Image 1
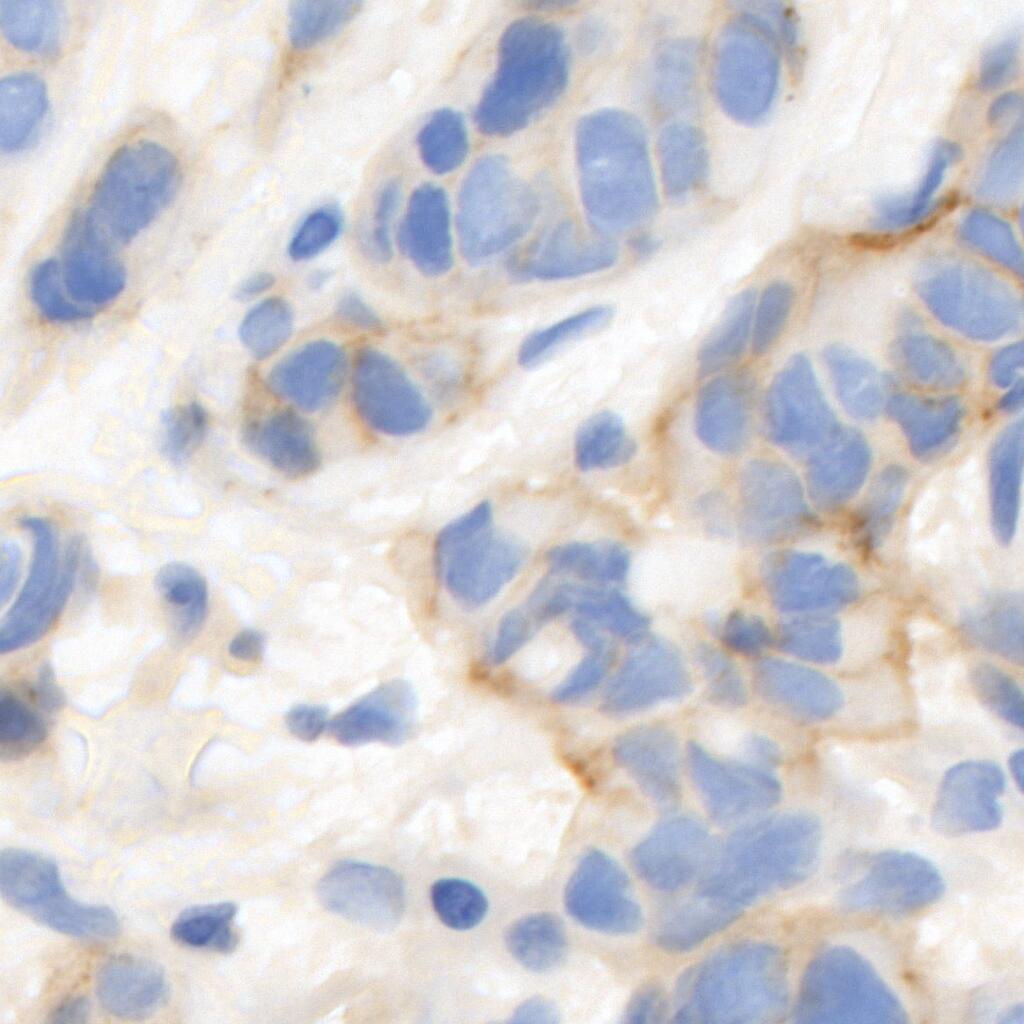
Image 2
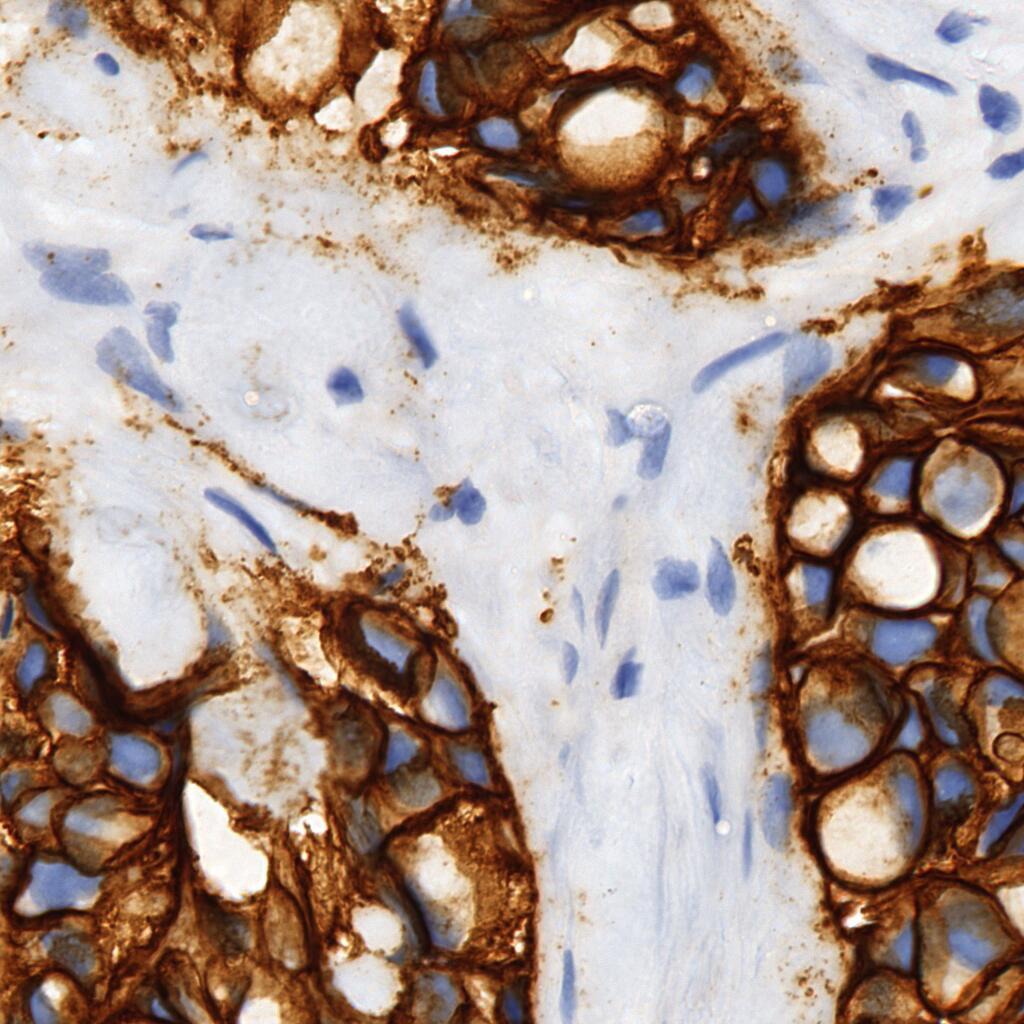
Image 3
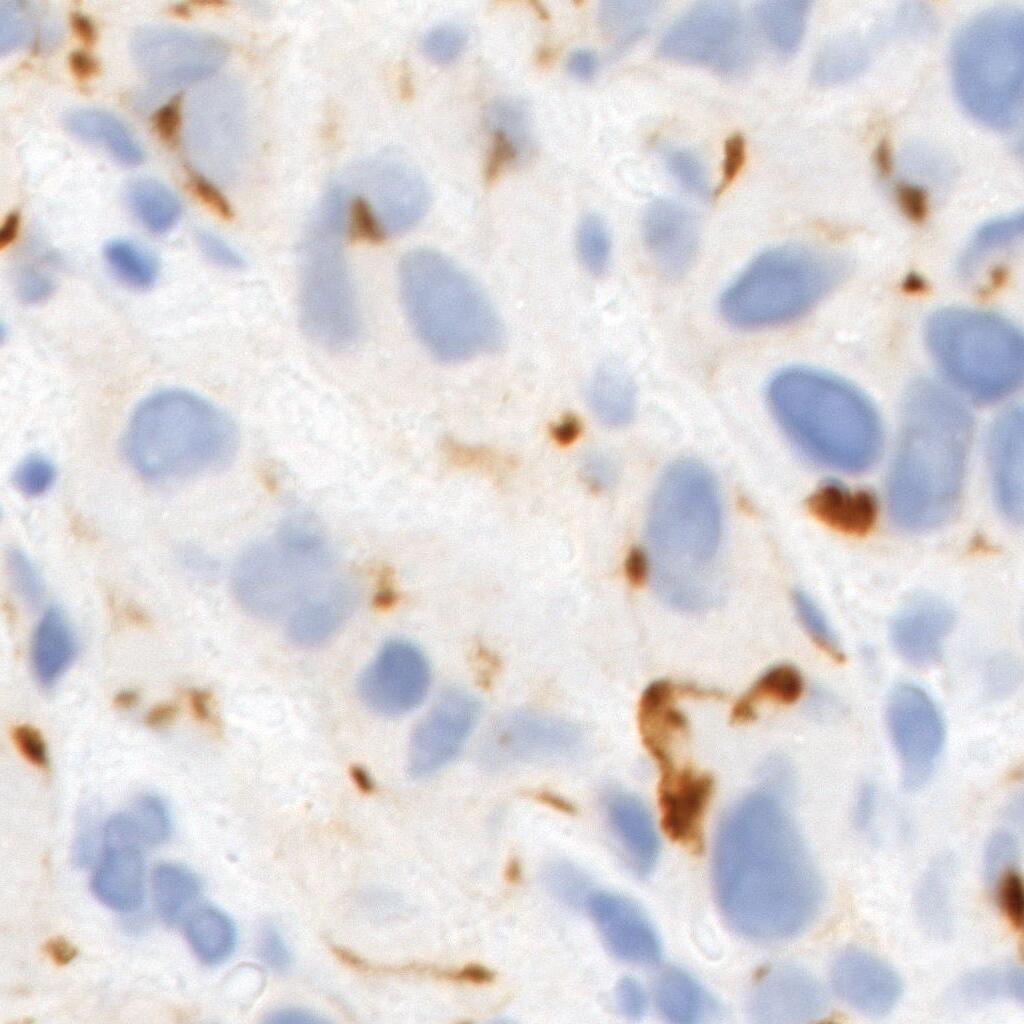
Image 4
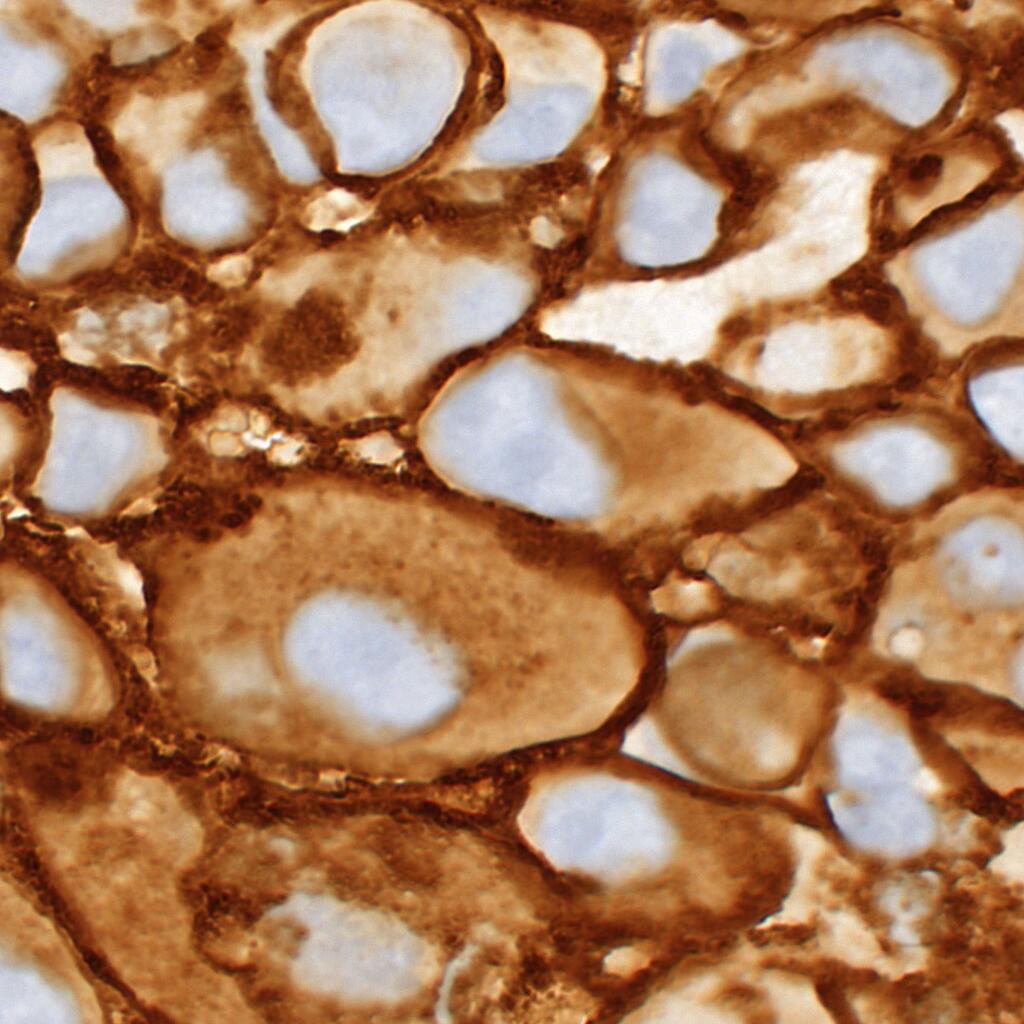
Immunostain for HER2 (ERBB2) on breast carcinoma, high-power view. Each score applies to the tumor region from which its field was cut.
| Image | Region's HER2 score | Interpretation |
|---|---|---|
| 1 | 1+ | negative |
| 2 | 3+ | positive |
| 3 | 1+ | negative |
| 4 | 3+ | positive |